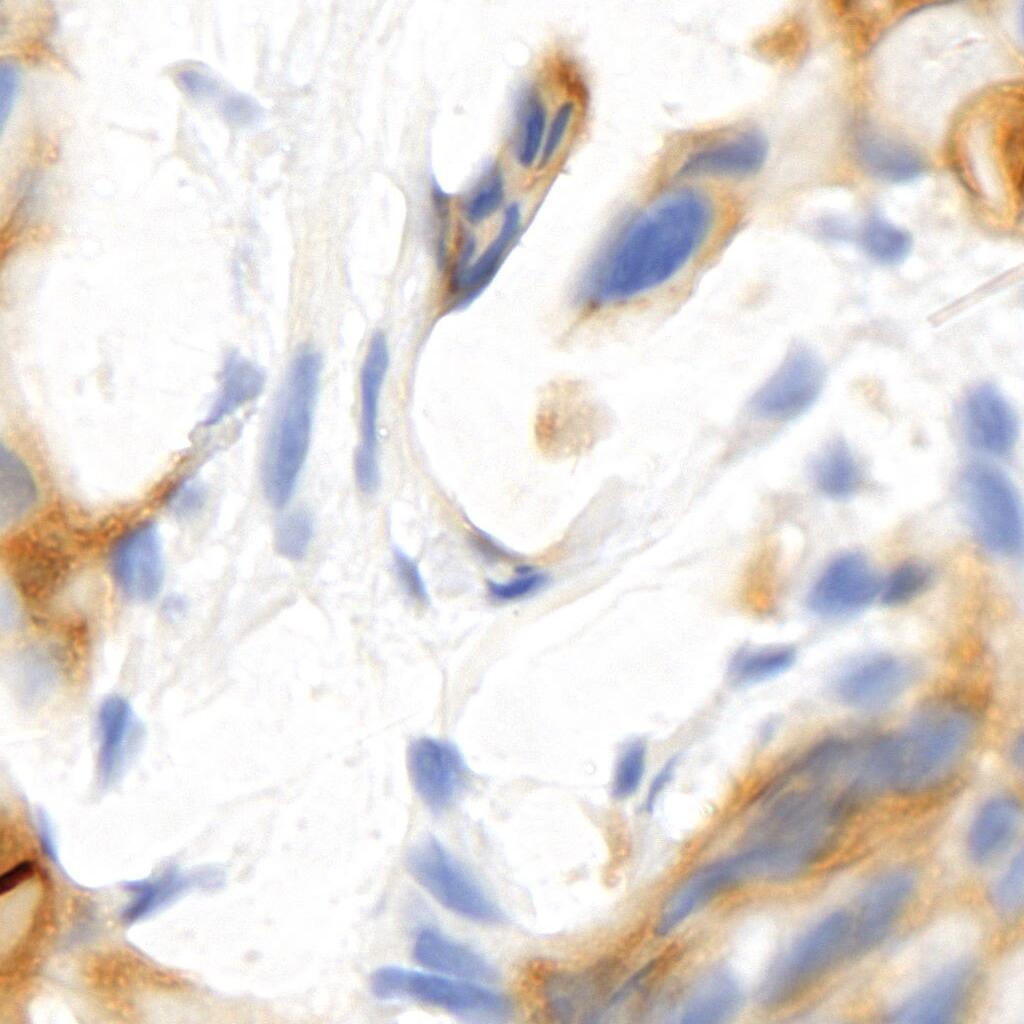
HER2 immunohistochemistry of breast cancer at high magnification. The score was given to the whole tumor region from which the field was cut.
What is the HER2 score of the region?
The region is equivocal for HER2 by immunohistochemistry (score 2+).